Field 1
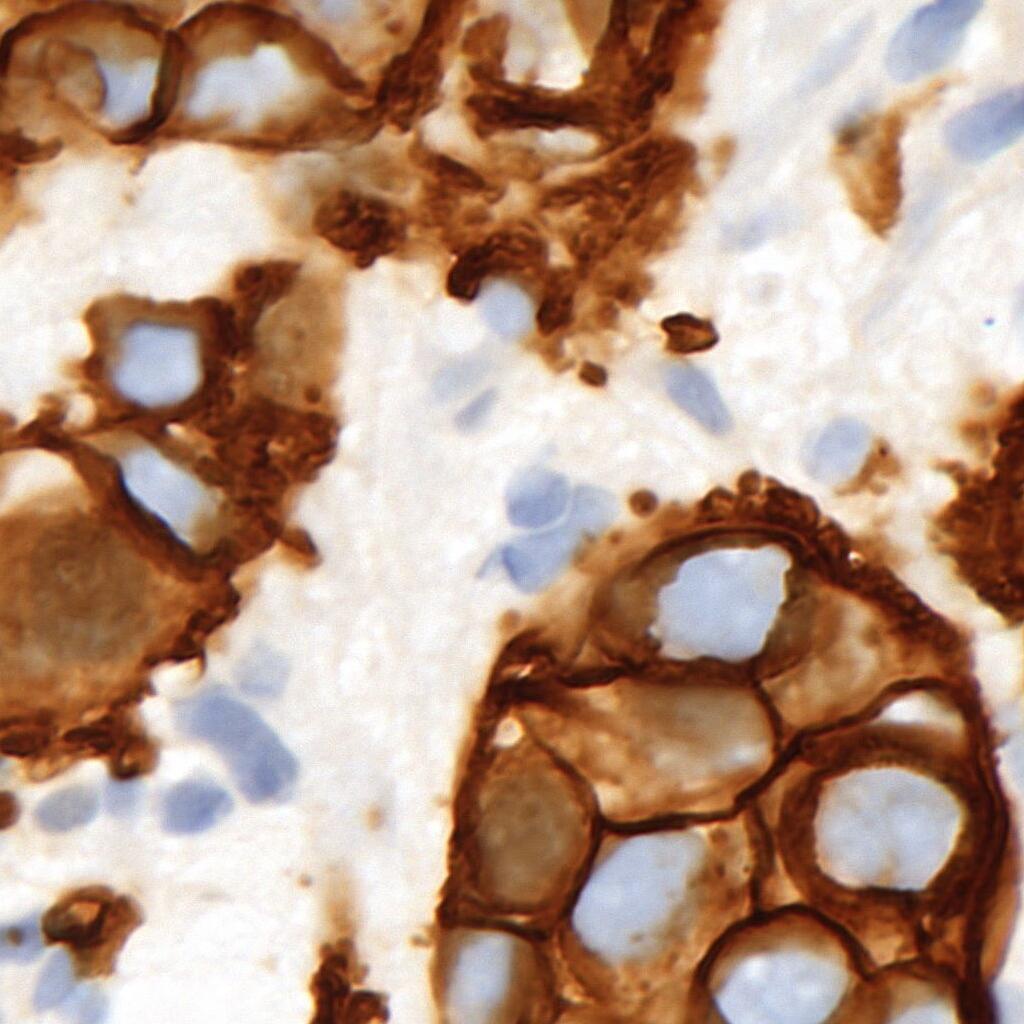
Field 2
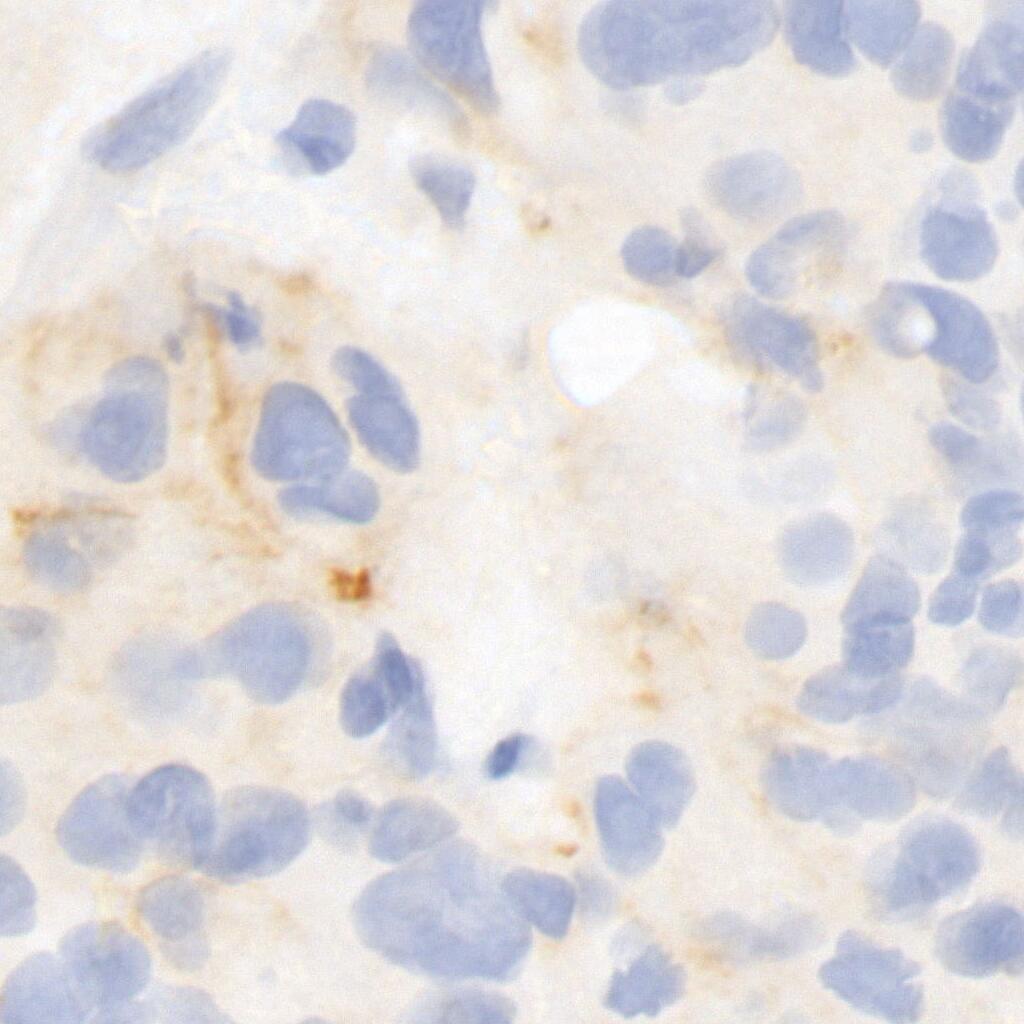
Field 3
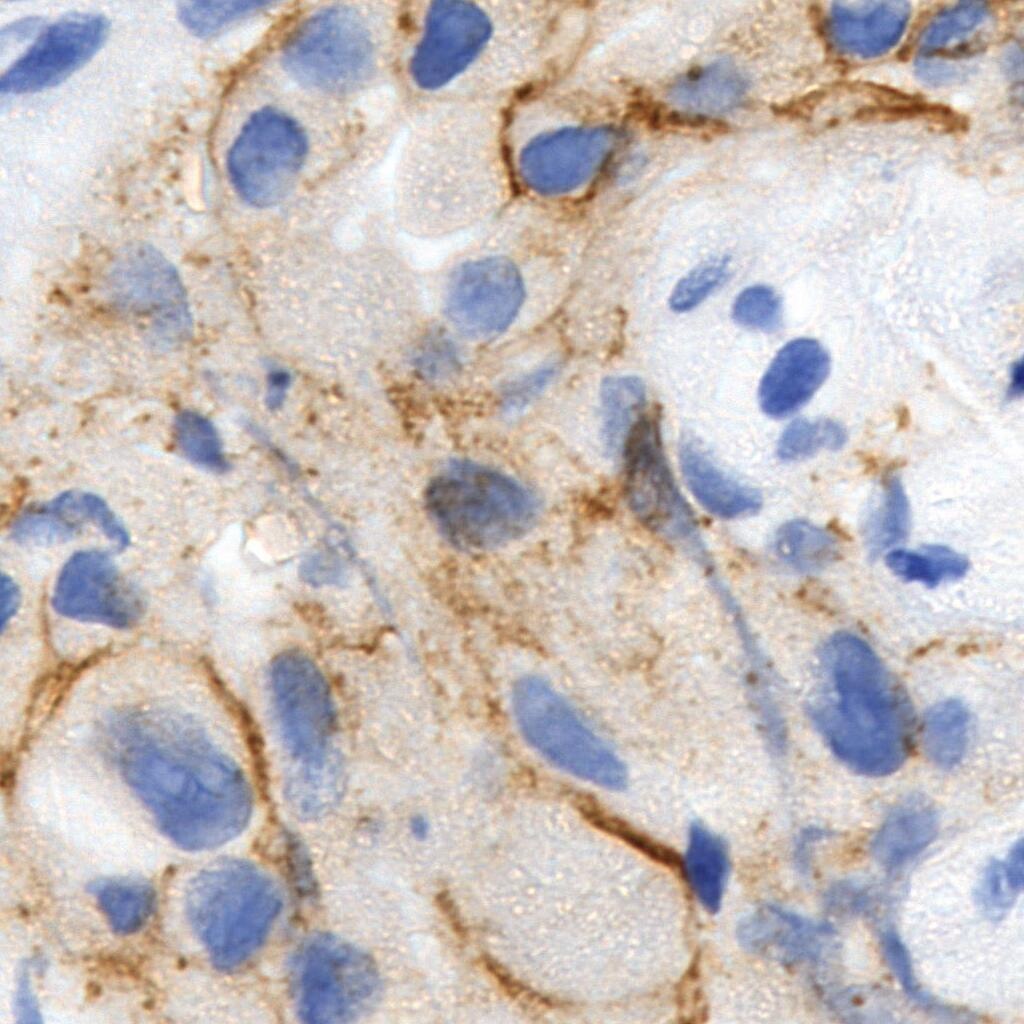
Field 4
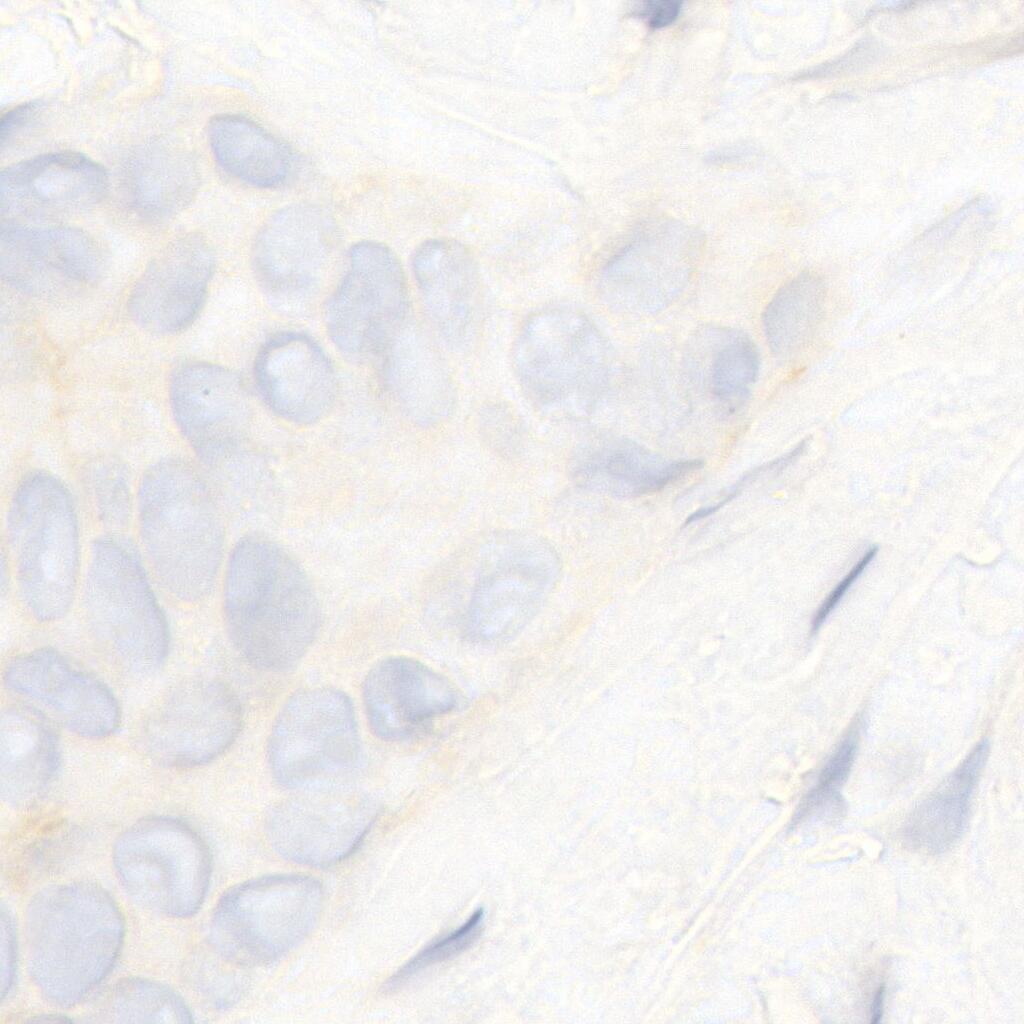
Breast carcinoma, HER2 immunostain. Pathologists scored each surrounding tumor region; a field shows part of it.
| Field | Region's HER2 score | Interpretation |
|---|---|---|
| 1 | 3+ | positive |
| 2 | 1+ | negative |
| 3 | 2+ | equivocal |
| 4 | 0 | negative |